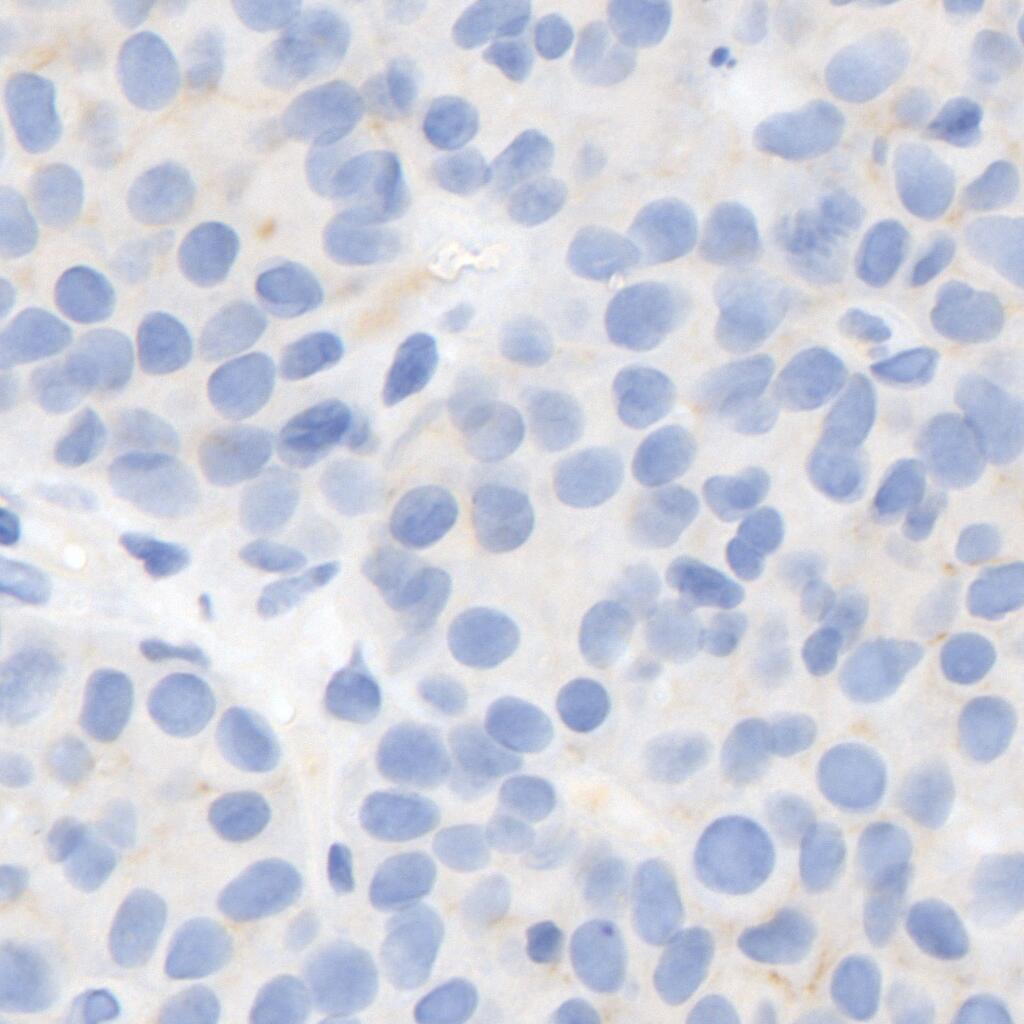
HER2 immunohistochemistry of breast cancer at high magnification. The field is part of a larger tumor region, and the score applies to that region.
HER2 score of the region: 0
Interpretation: negative